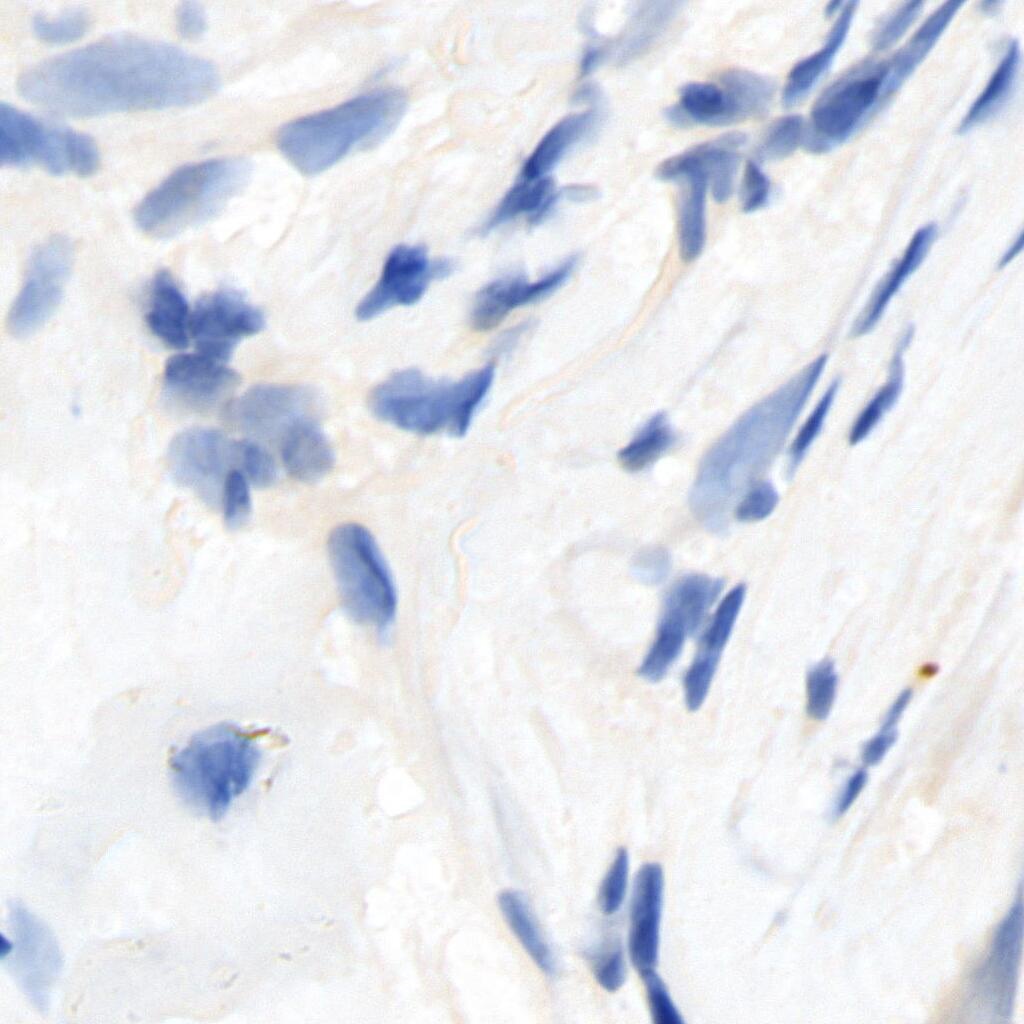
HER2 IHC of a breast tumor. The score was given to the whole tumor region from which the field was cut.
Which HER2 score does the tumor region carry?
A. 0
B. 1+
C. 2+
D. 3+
A. 0